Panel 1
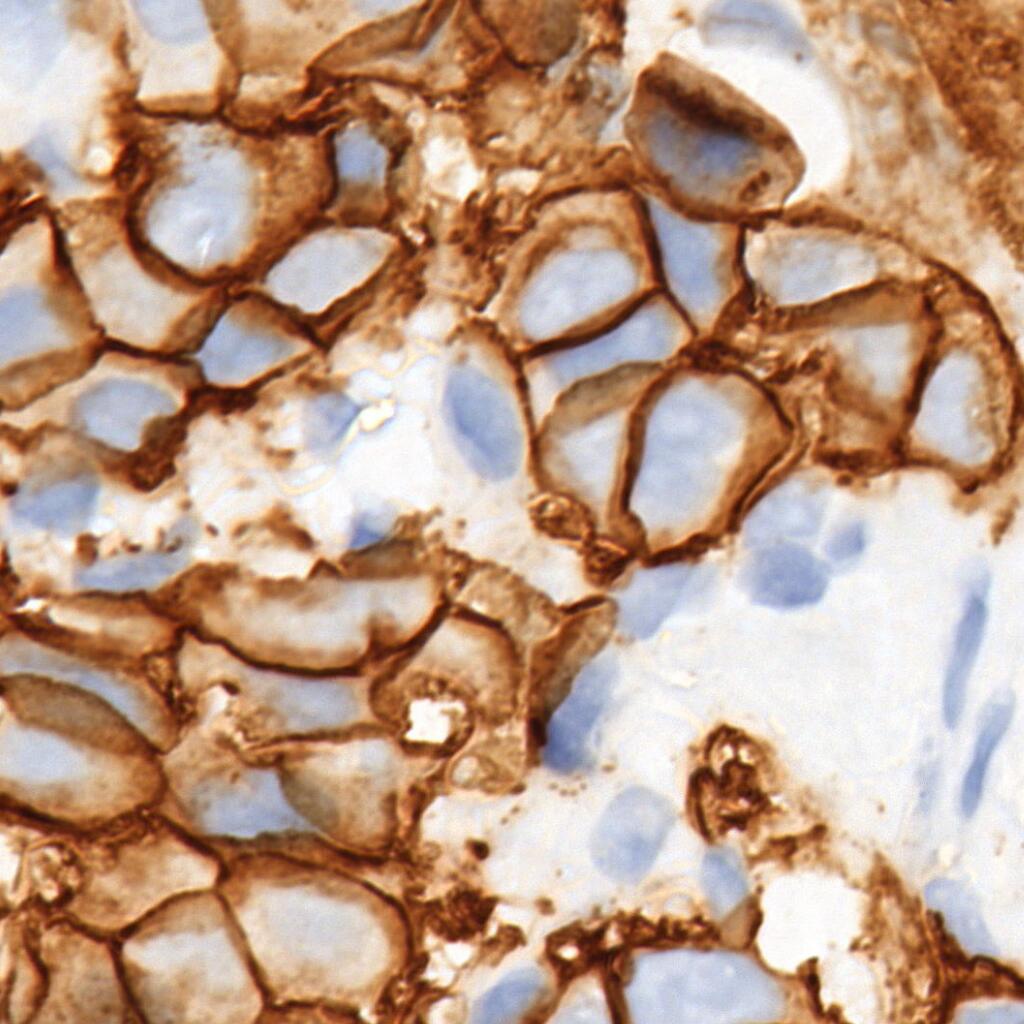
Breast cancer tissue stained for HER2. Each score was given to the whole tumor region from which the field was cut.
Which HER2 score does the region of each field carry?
Region's HER2 IHC score: 3+, positive.
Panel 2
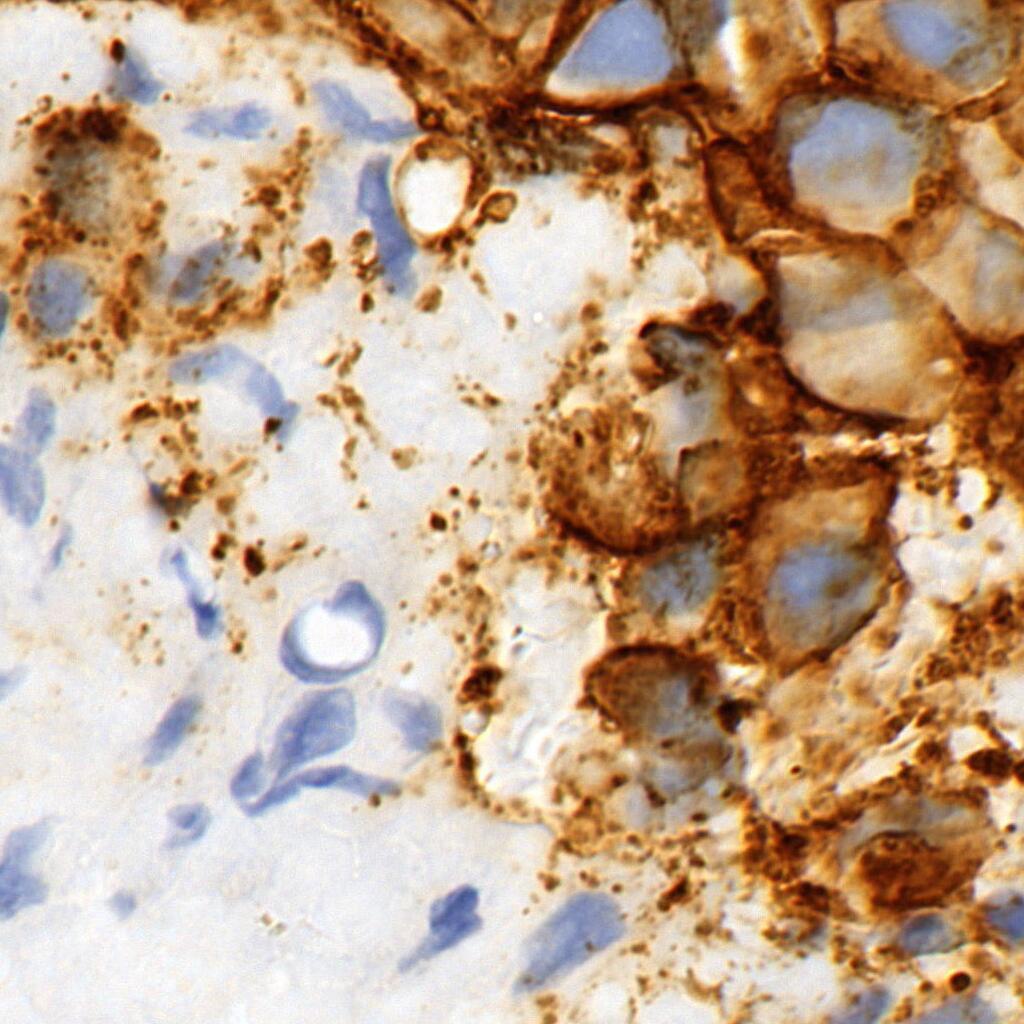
The region scores 3+, which is positive.